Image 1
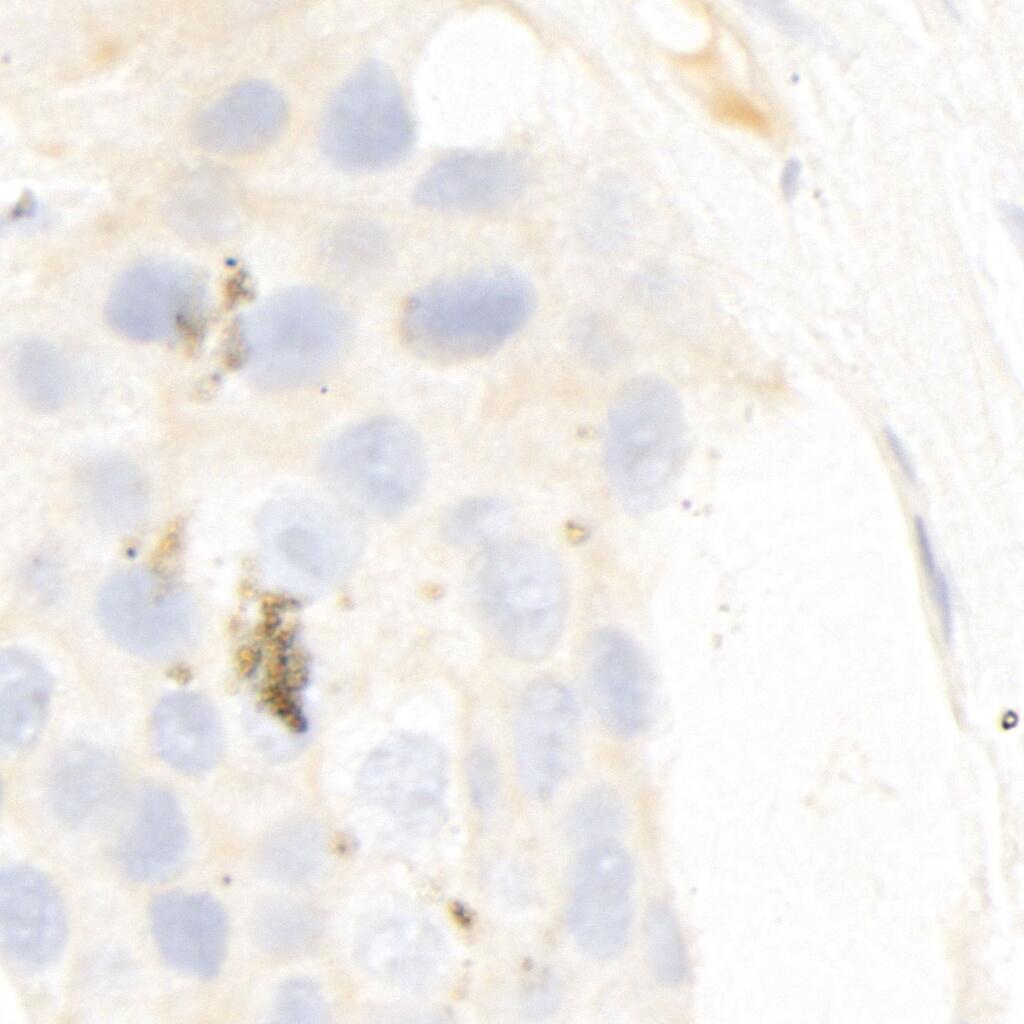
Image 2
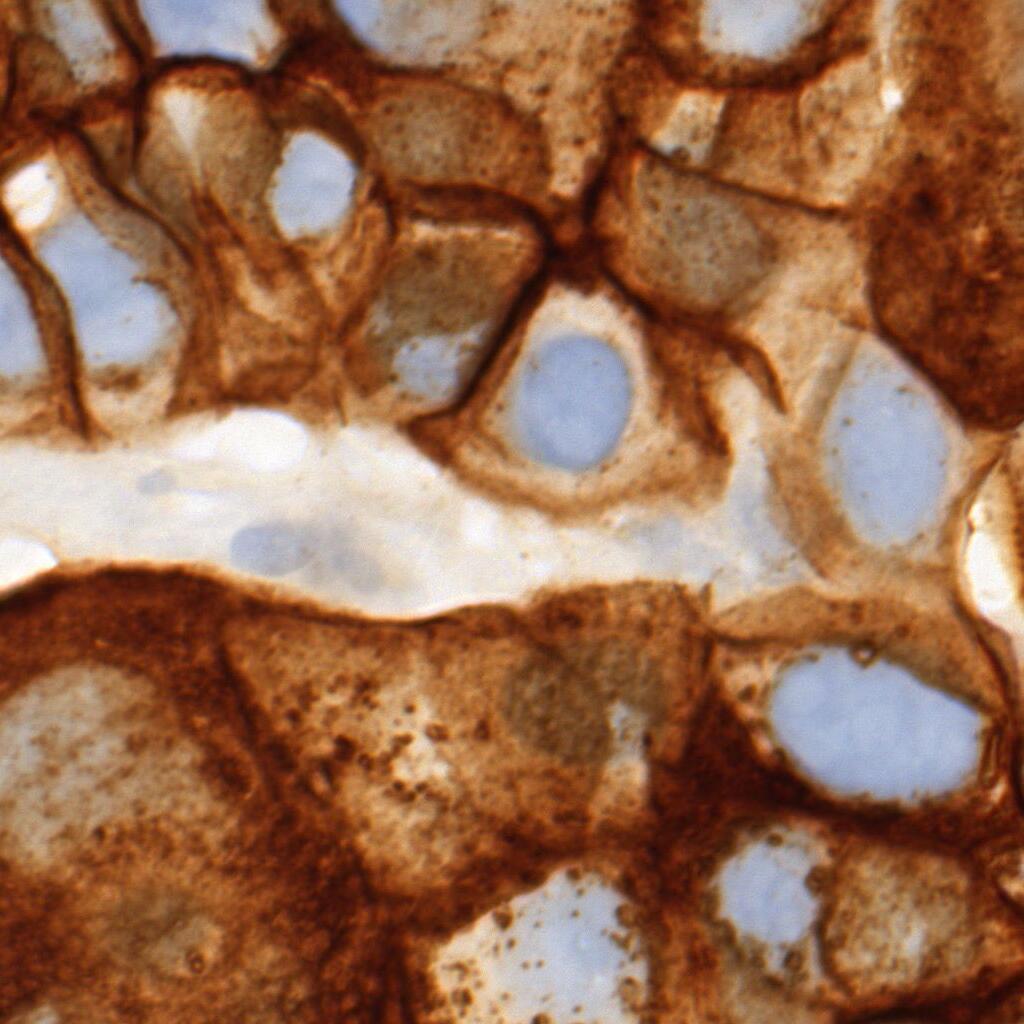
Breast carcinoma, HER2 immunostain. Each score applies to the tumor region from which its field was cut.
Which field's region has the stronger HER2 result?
The region of Image 2 (3+) scores higher than the region of Image 1 (0).
Image 1: negative.
Image 2: positive.